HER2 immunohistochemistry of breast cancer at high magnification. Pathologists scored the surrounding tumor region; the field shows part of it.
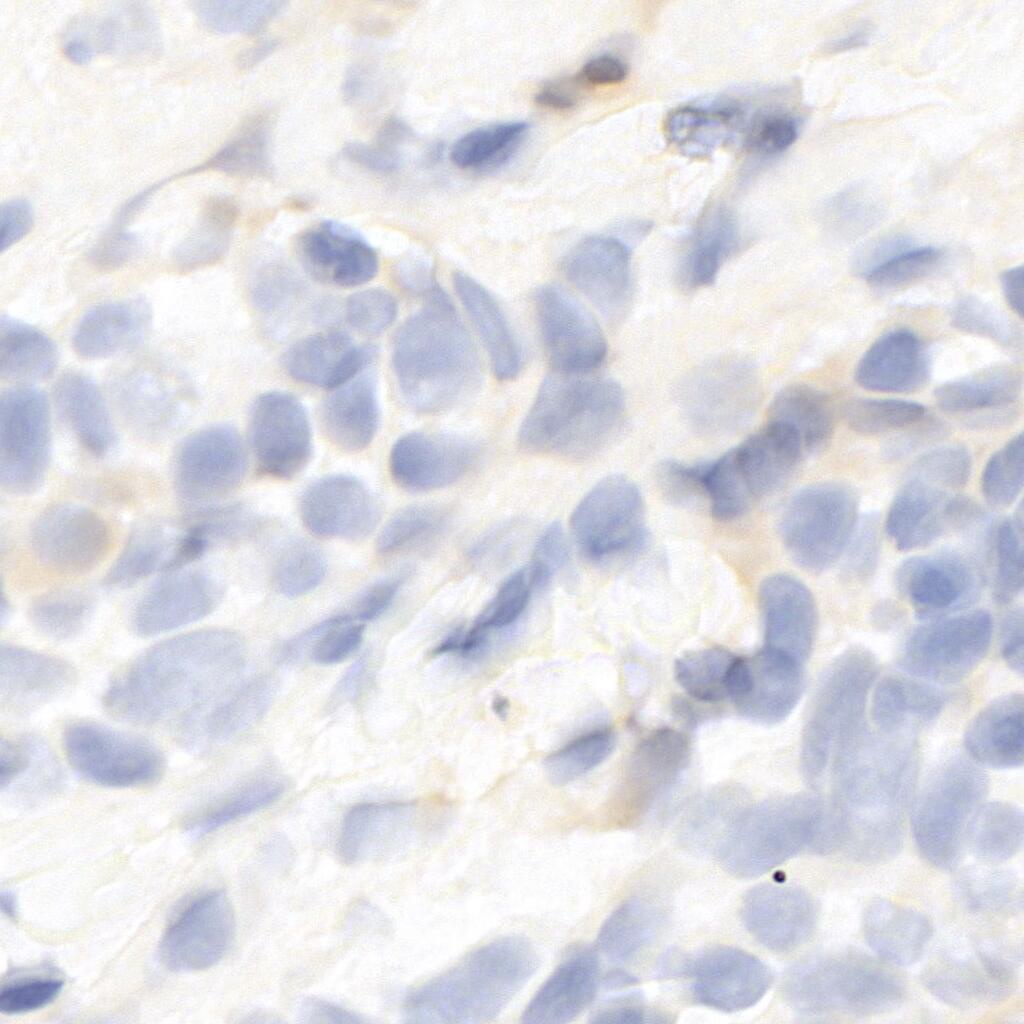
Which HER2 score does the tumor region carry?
HER2 score of the region: 0, negative.